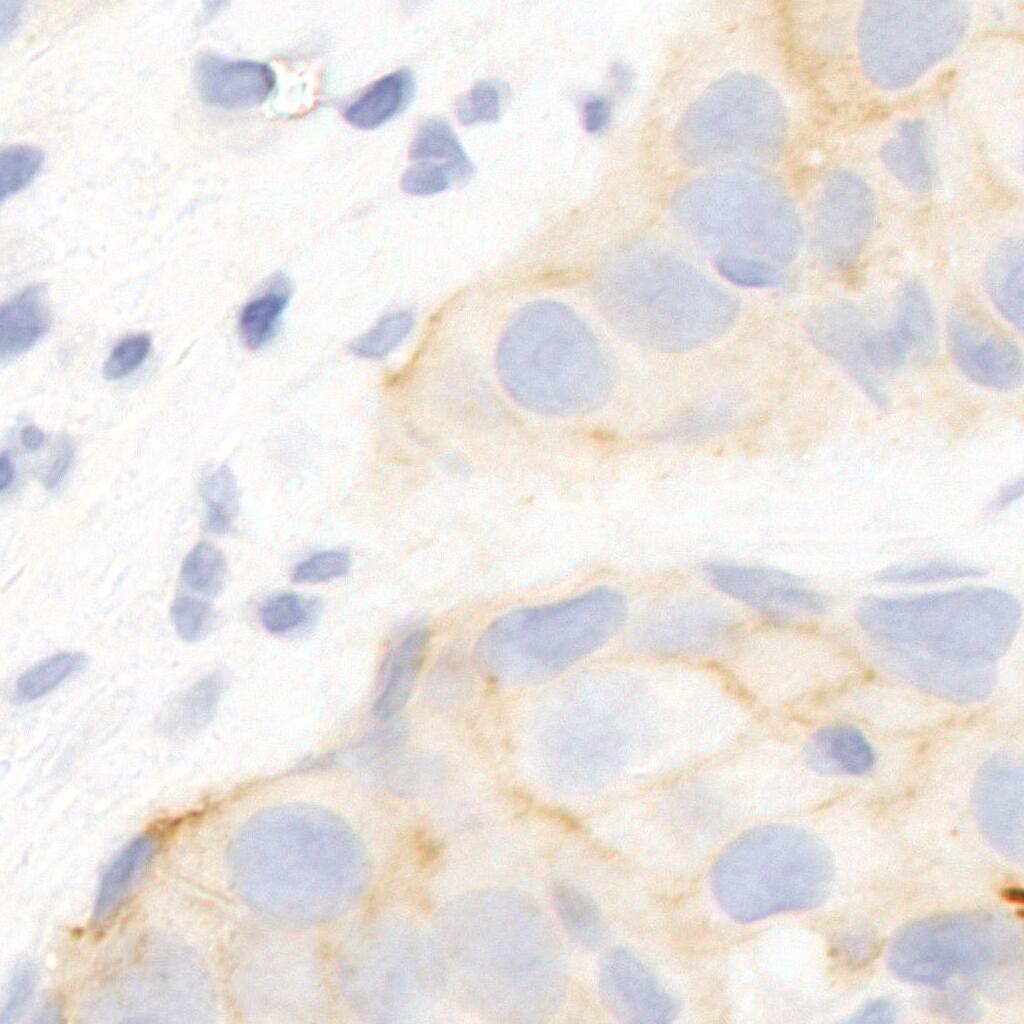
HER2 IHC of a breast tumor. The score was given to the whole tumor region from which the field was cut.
IHC score of the tumor region: 1+
Interpretation: negative